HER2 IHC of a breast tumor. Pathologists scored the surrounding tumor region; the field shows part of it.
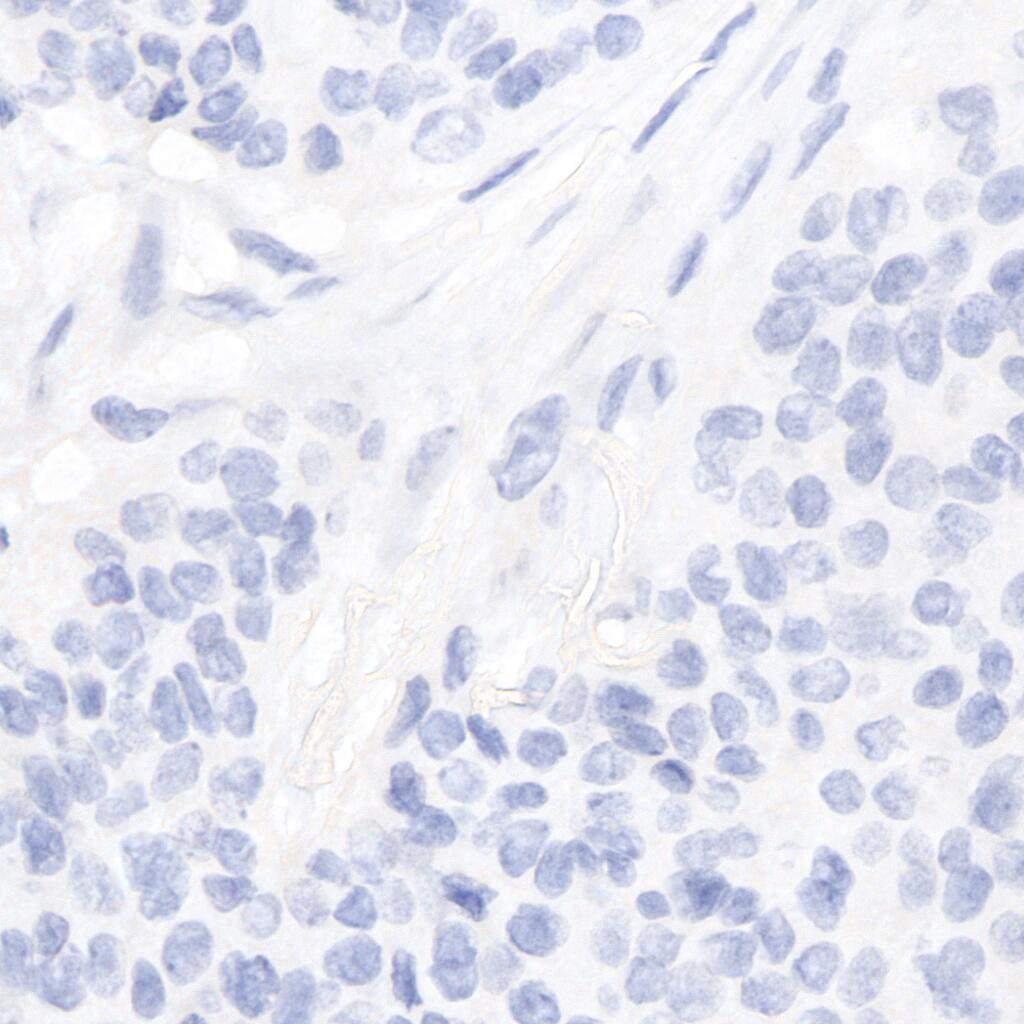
The region is negative for HER2 by immunohistochemistry (score 0). One field does not decide a patient's score, which is read over all tumor cells in the specimen.